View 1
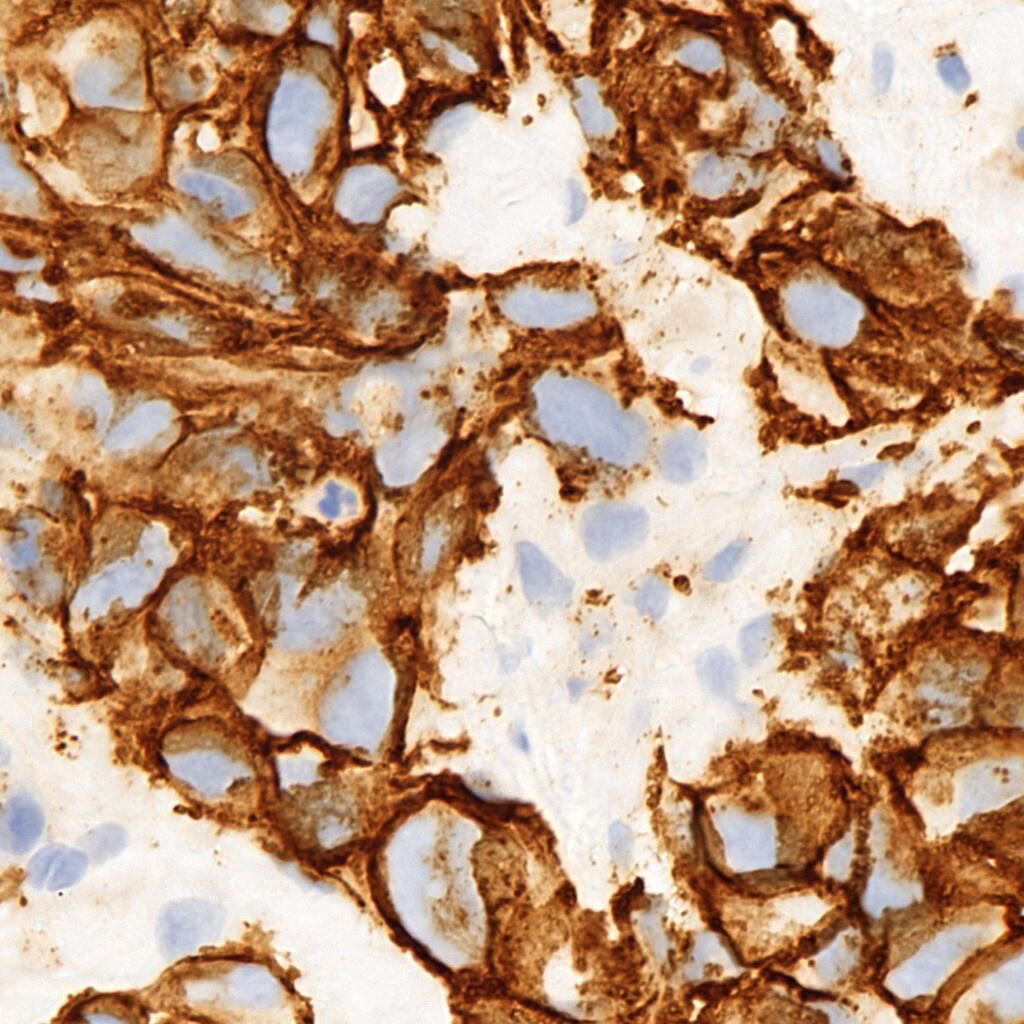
Breast carcinoma, HER2 immunostain.
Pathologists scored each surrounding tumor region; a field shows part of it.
The region is positive for HER2 by immunohistochemistry (score 3+).
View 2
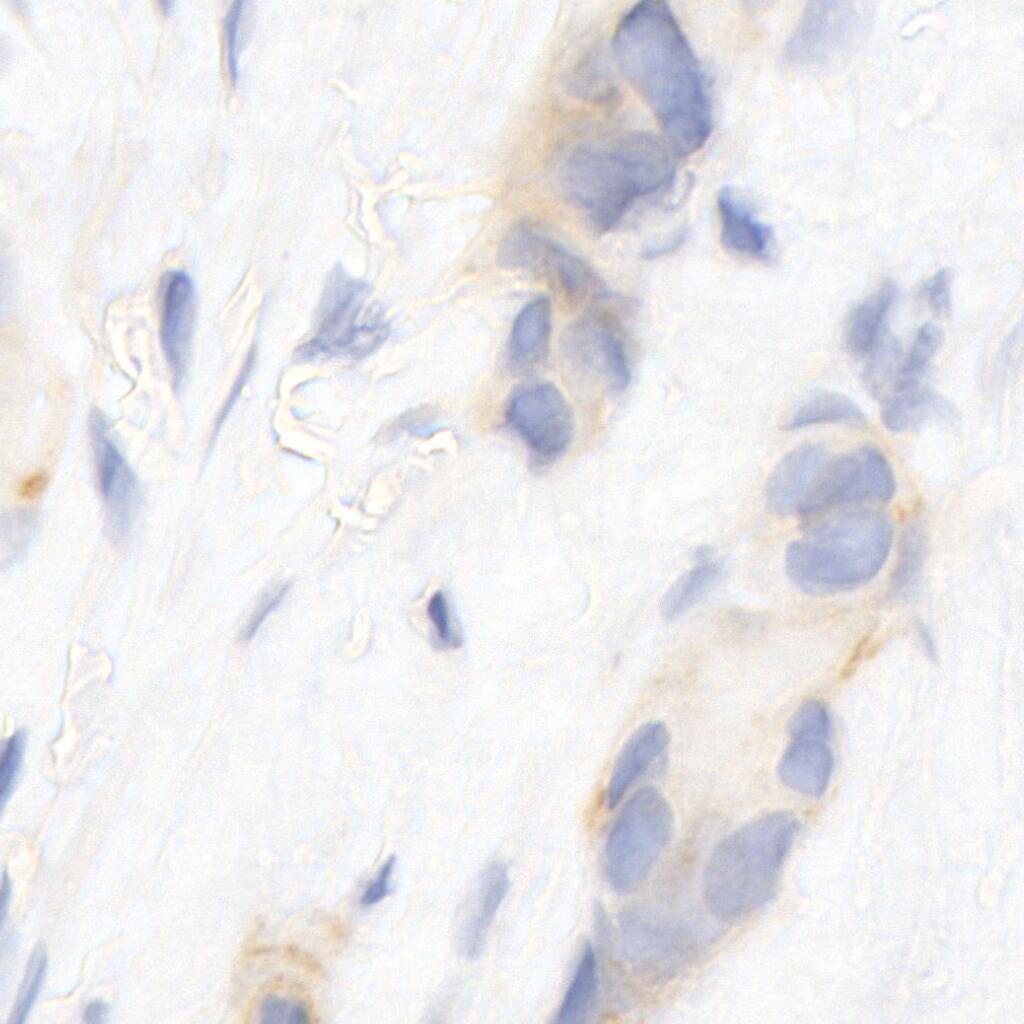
The region scores 1+, which is negative.
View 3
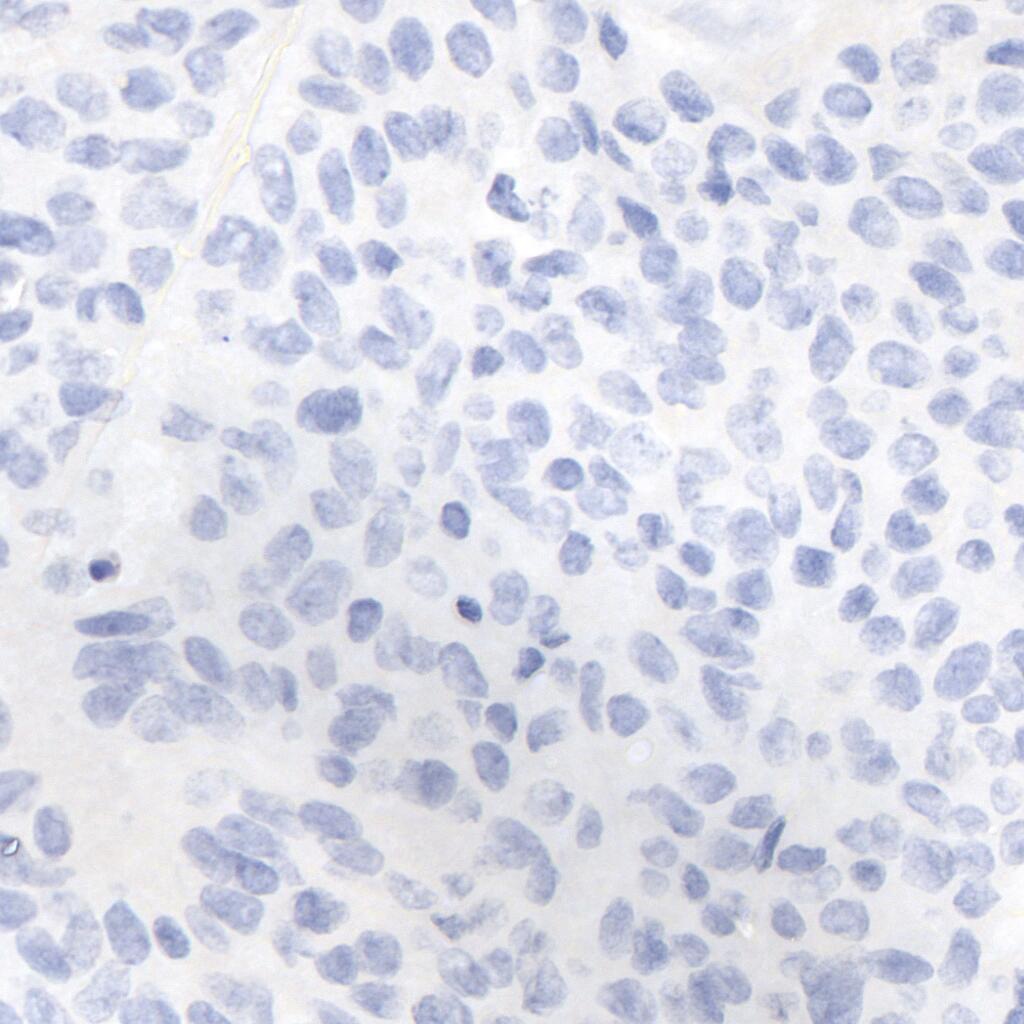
IHC score of the tumor region: 0 (negative).
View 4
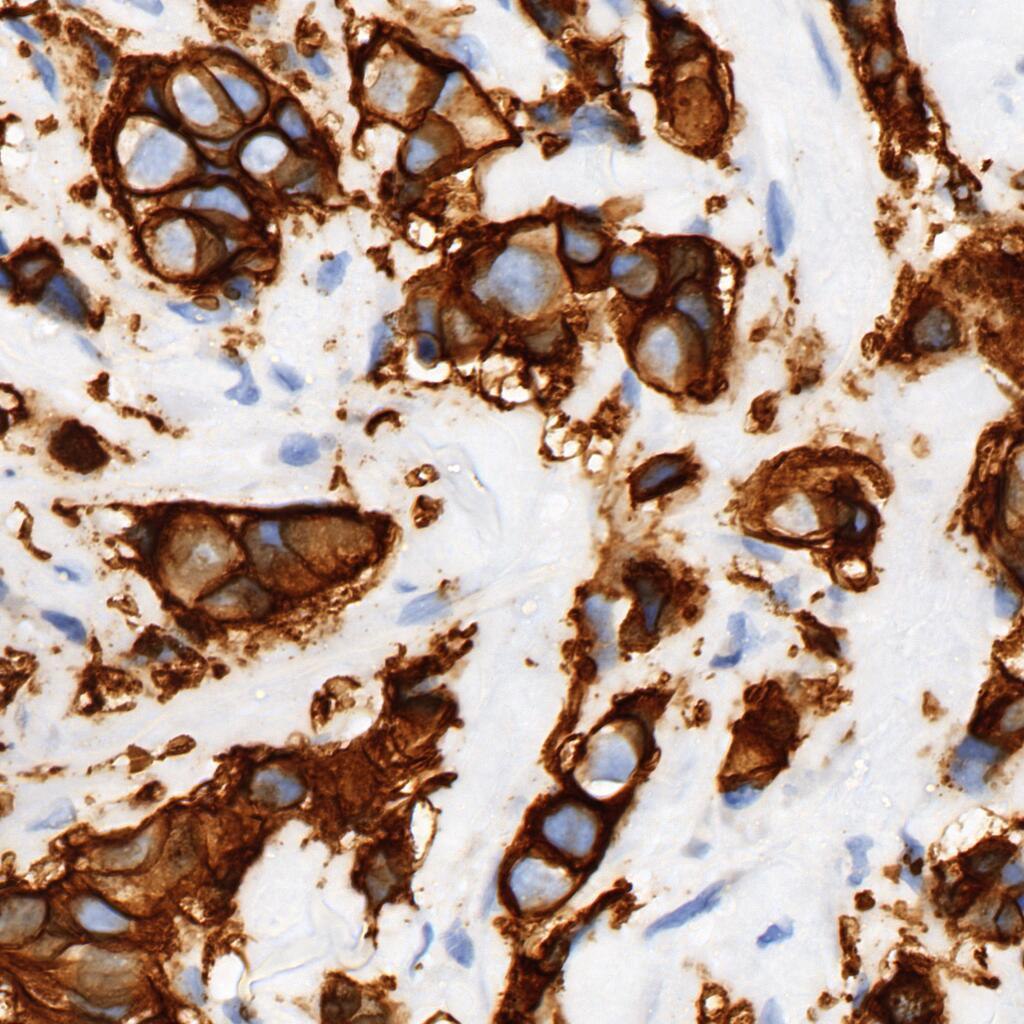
The region scores 3+, which is positive.